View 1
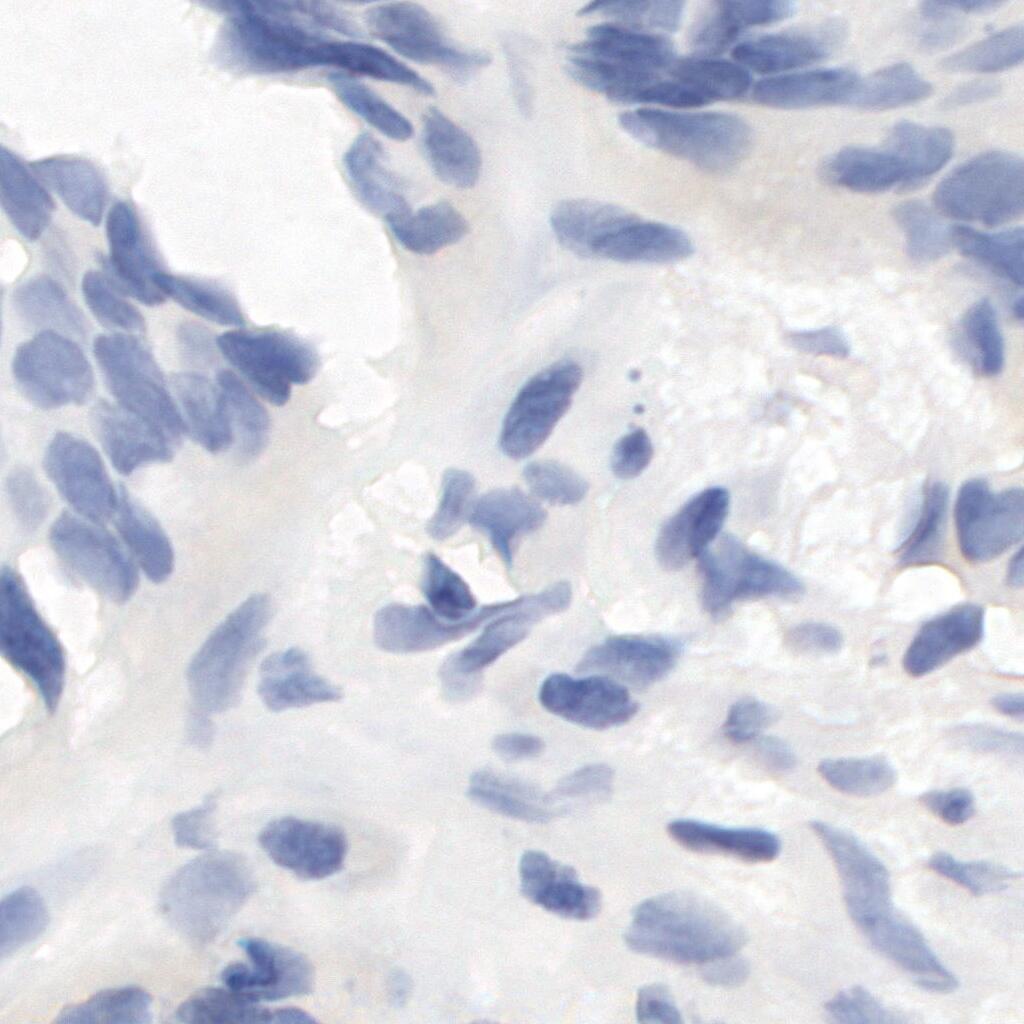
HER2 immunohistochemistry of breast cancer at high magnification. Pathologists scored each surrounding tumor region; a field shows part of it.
{"region_her2_ihc_score": "0", "interpretation": "negative"}
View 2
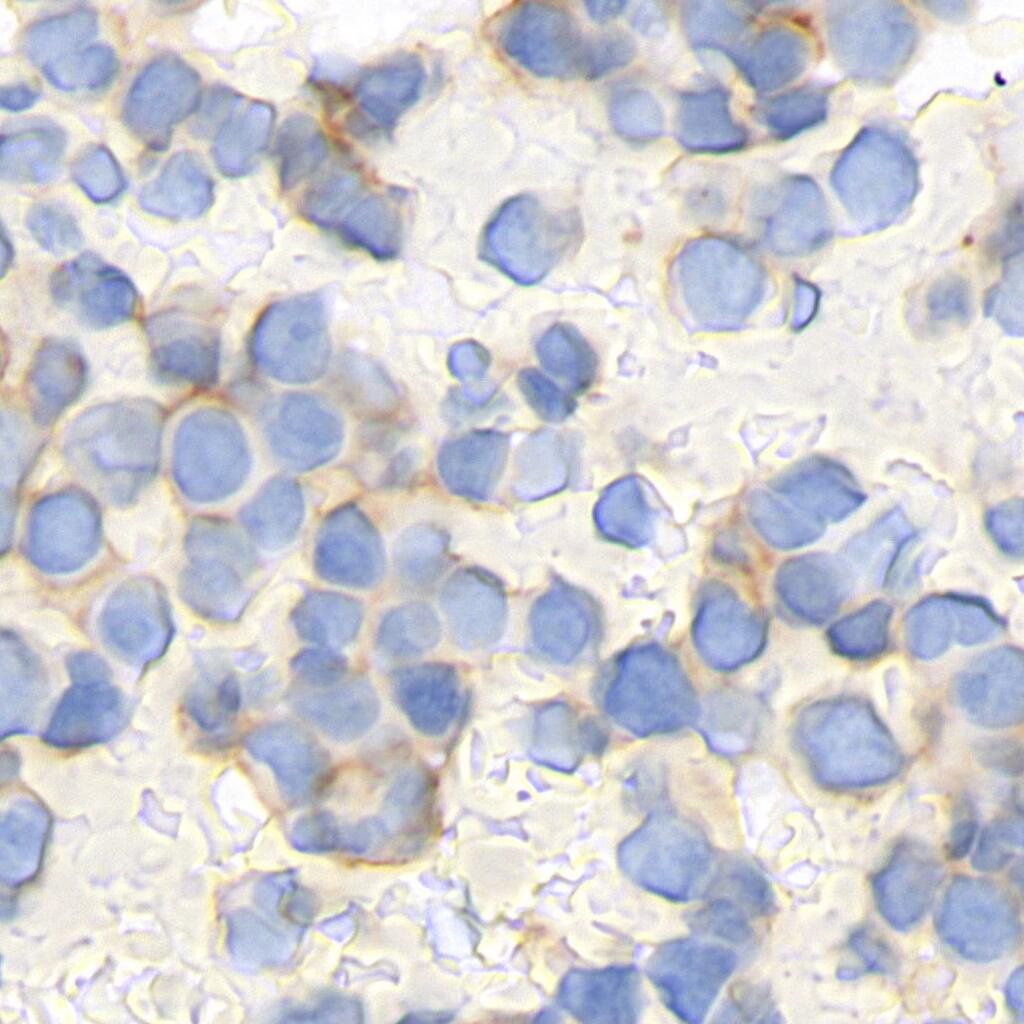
{"region_her2_ihc_score": "1+", "interpretation": "negative"}
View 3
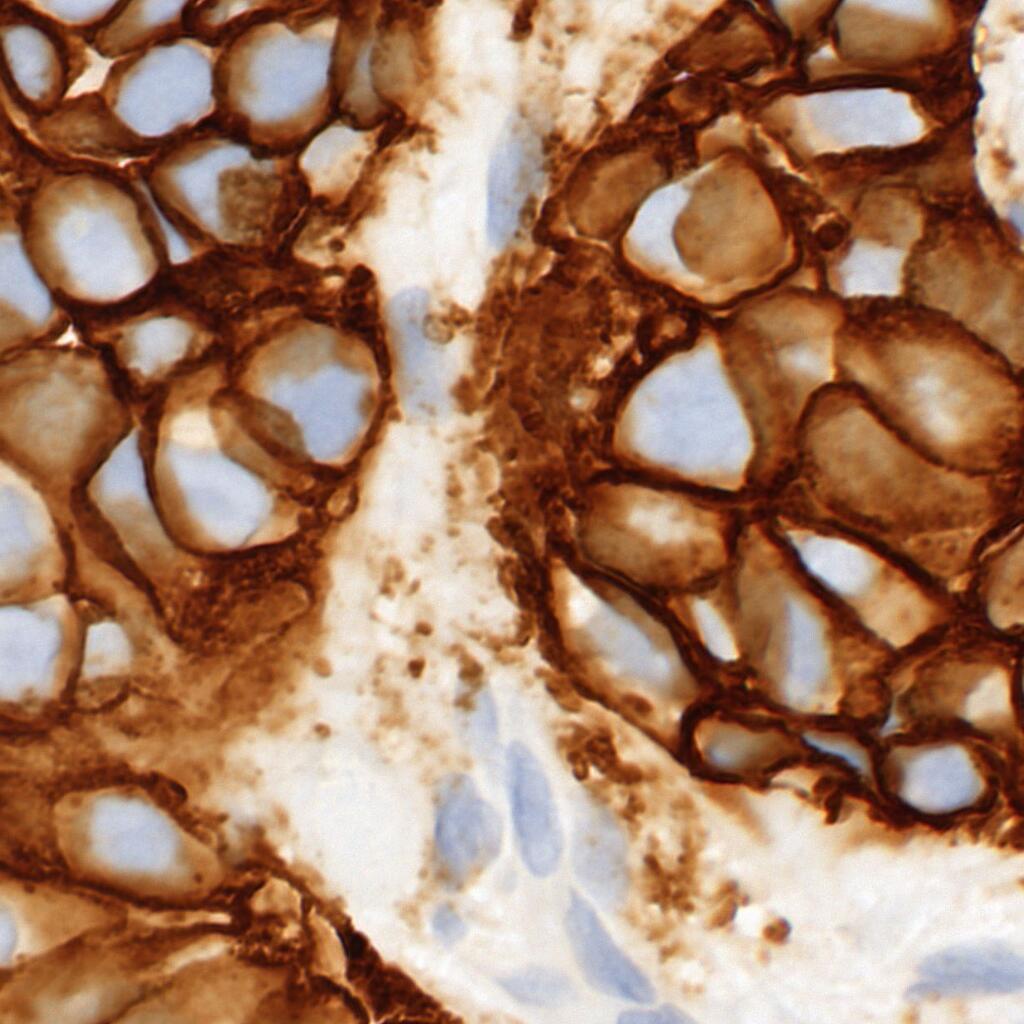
{"region_her2_score": "3+", "interpretation": "positive"}